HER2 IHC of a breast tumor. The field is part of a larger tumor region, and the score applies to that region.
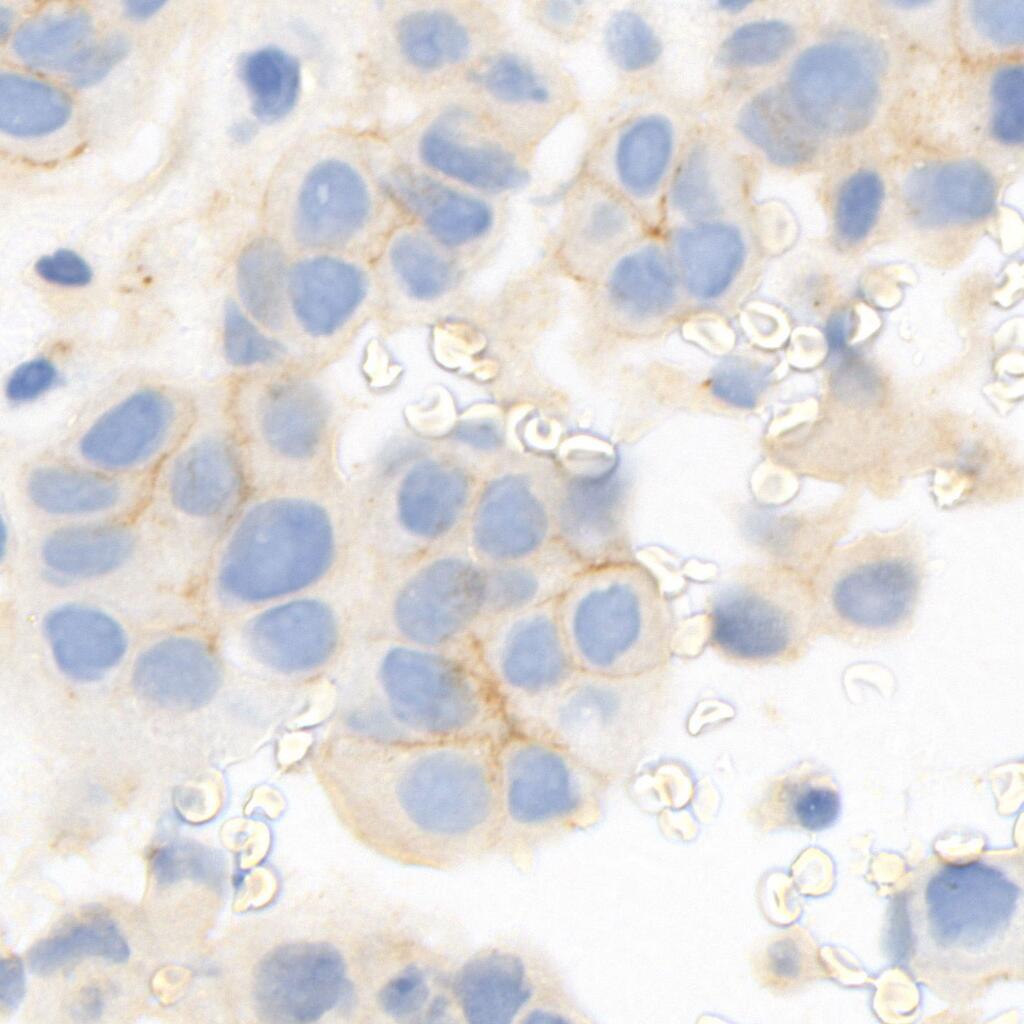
IHC score of the tumor region: 1+
Interpretation: negative